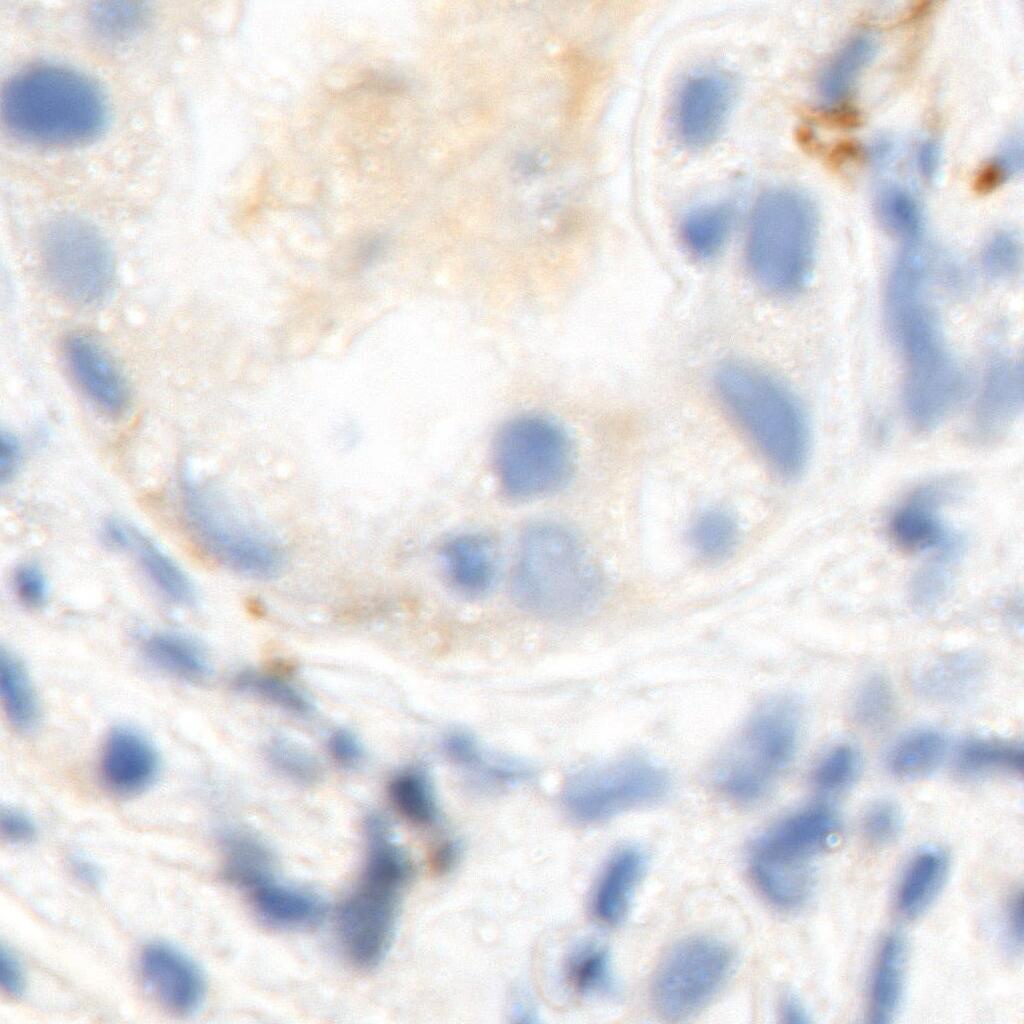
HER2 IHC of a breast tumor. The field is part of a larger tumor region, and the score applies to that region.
Region's HER2 IHC score: 0
Interpretation: negative